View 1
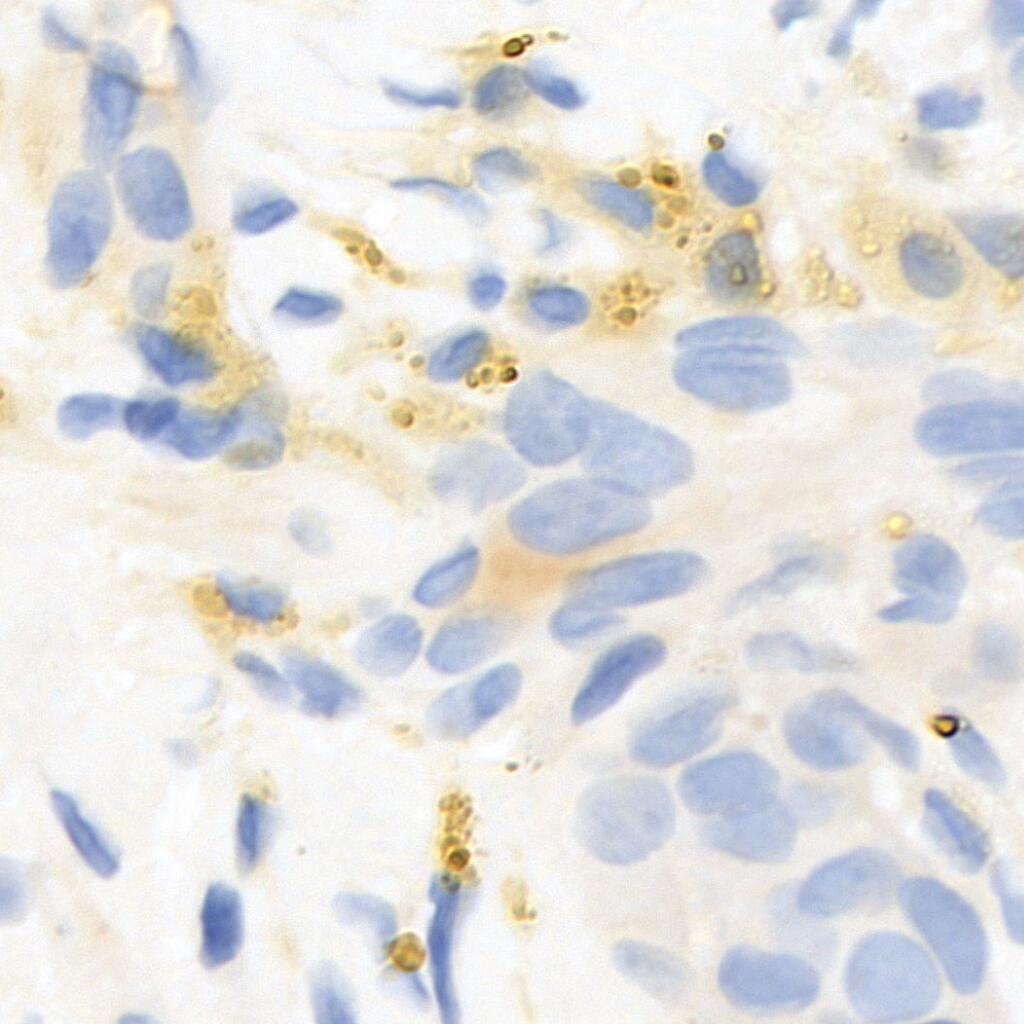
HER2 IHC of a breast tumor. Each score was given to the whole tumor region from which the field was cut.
Region's HER2 IHC score: 0 (negative).
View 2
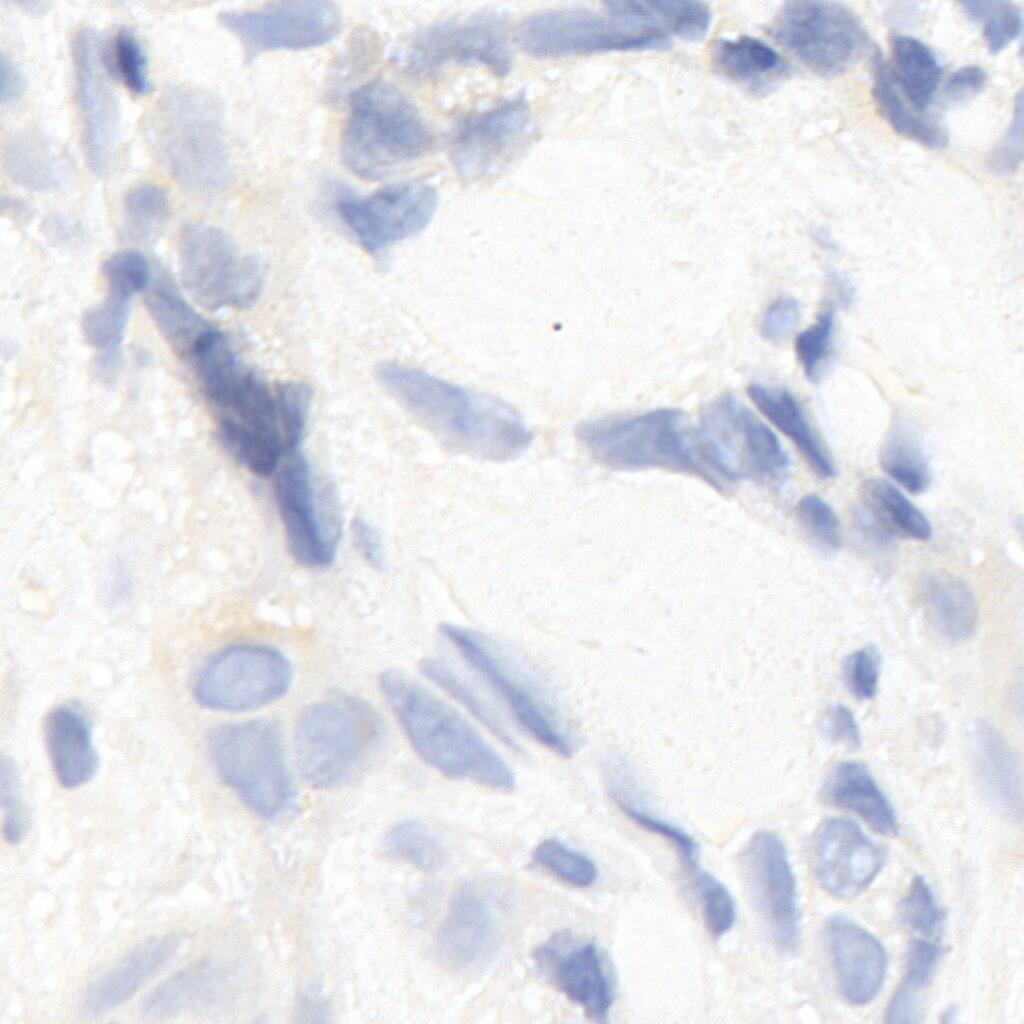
IHC score of the tumor region: 0 (negative).
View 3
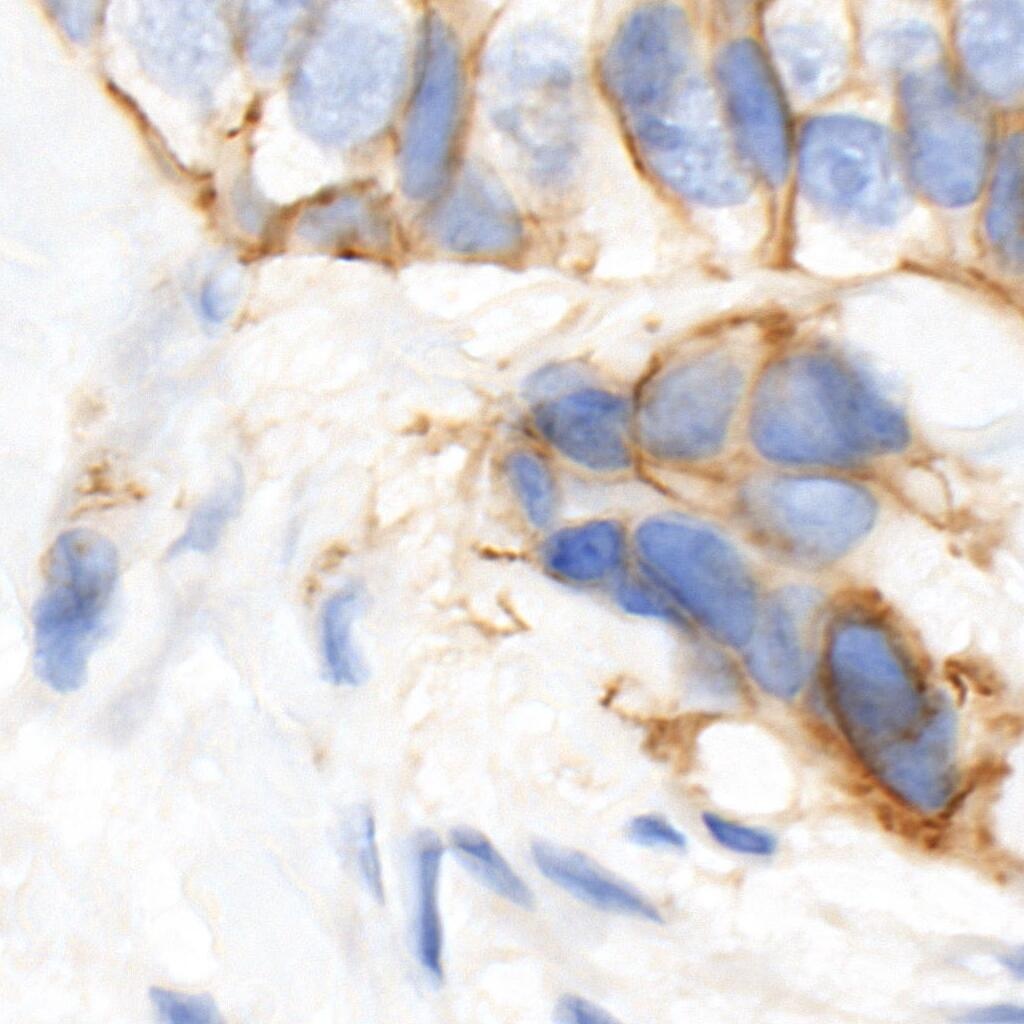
IHC score of the tumor region: 2+, equivocal. This score means weak to moderate complete membrane staining in more than 10% of tumor cells.